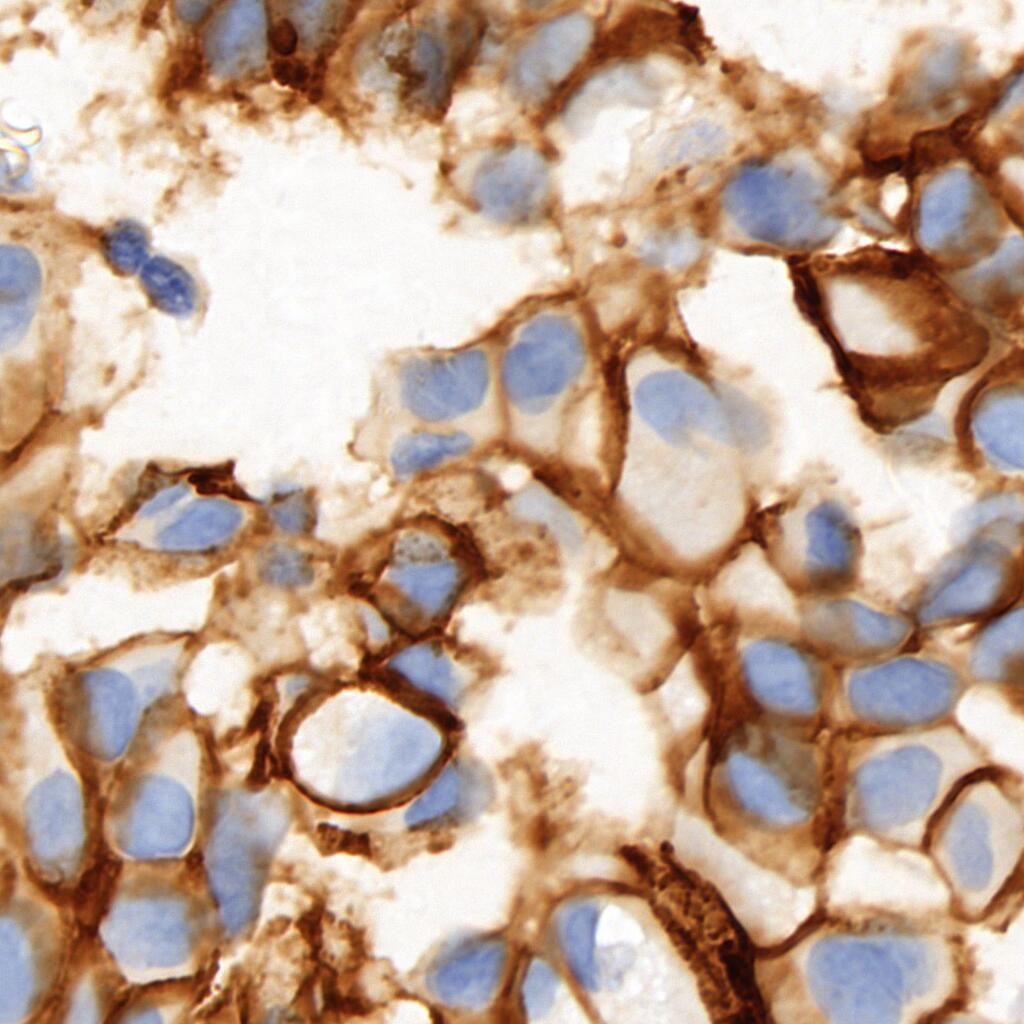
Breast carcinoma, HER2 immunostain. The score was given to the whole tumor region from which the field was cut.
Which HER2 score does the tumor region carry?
IHC score of the tumor region: 3+, positive. This score means strong, complete circumferential membrane staining in more than 10% of tumor cells.